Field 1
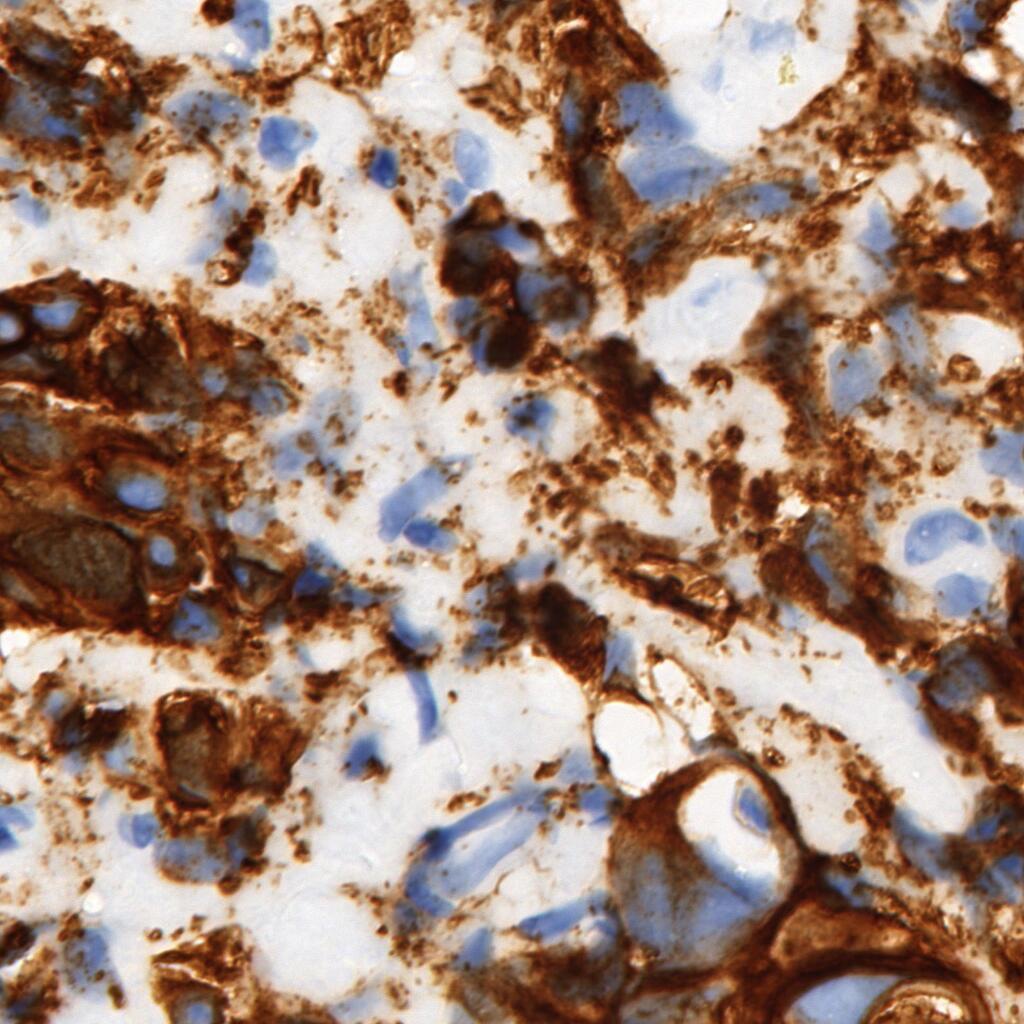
Breast cancer tissue stained for HER2.
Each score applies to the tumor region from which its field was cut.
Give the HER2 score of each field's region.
Region's HER2 IHC score: 3+, positive. This score means intense, complete circumferential membrane staining in over 10% of tumor cells. A patient's HER2 score is read over the whole tumor, not one field.
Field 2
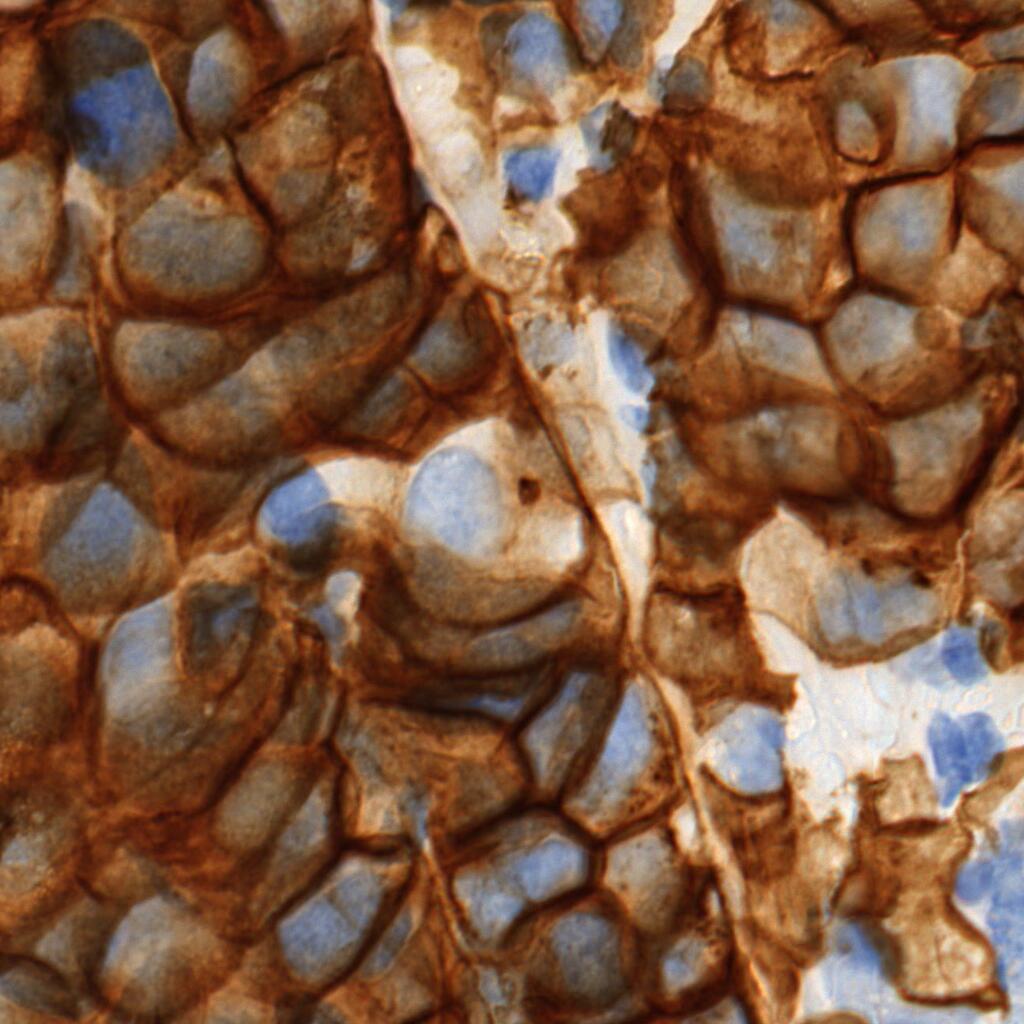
Region's HER2 IHC score: 3+ (positive).